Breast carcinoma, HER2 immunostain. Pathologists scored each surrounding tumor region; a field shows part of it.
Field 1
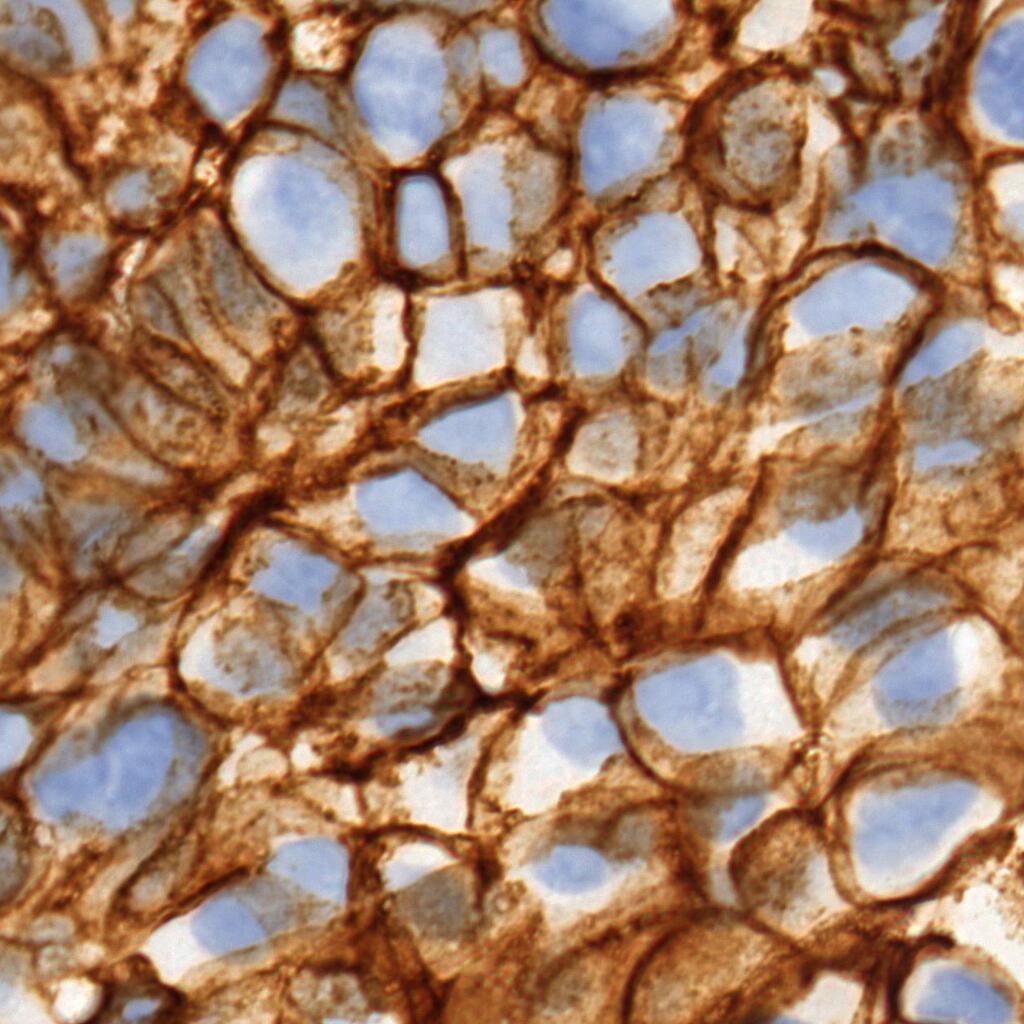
HER2 score of the region: 3+, positive.
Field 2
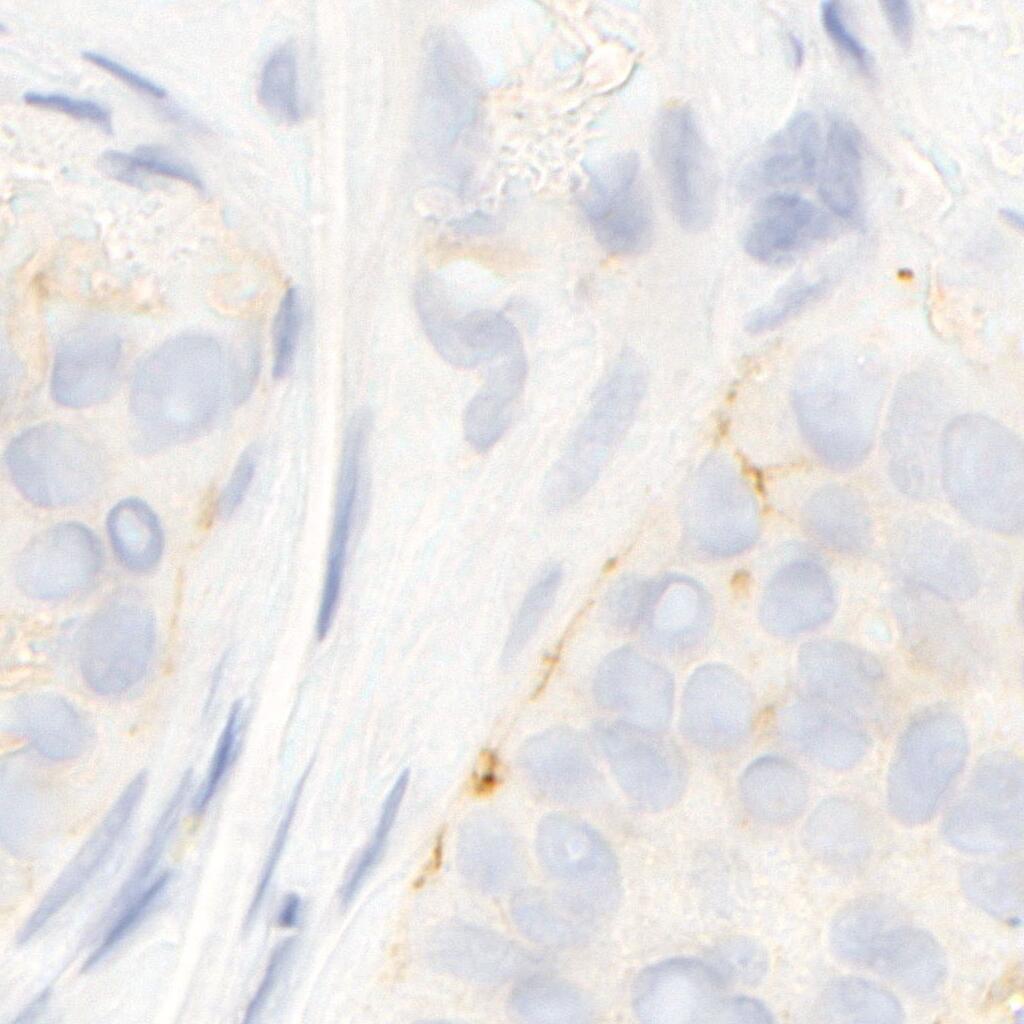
IHC score of the tumor region: 0 (negative).
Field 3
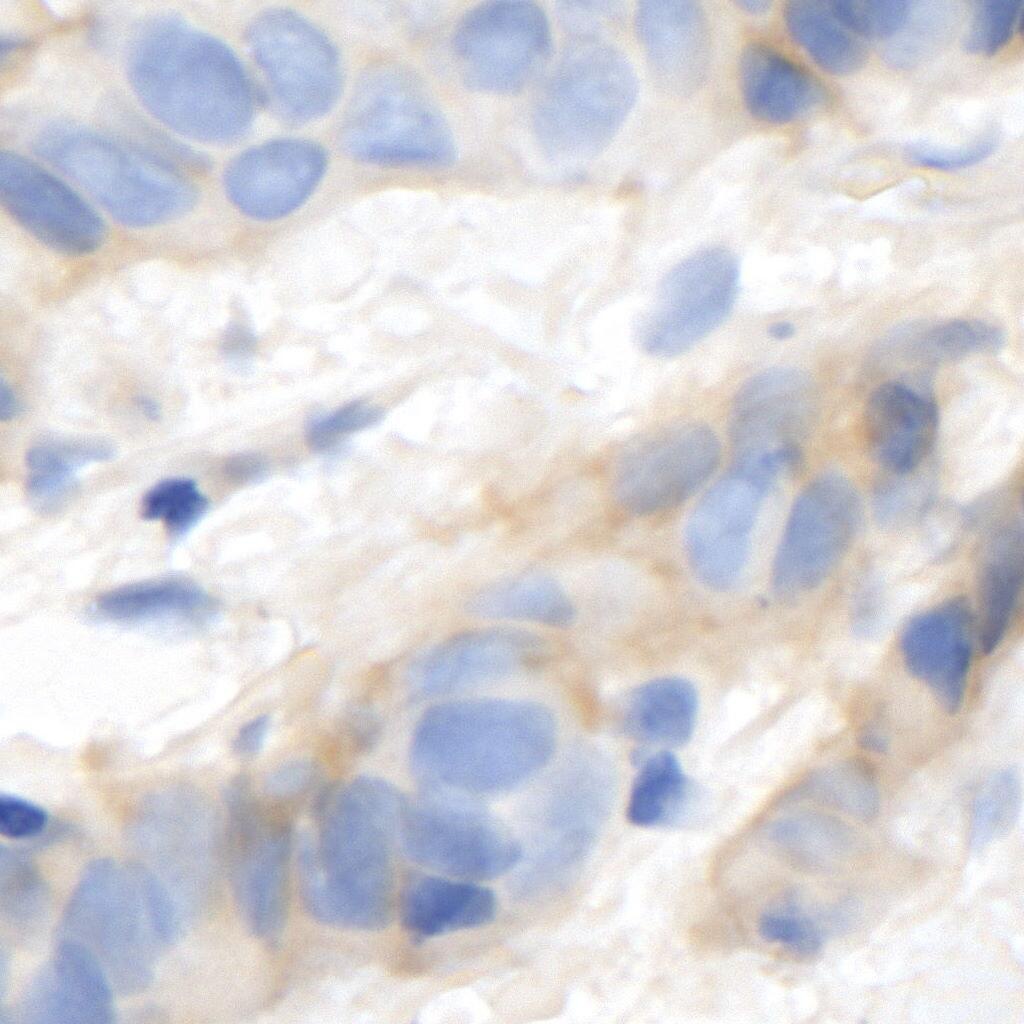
HER2 score of the region: 1+, negative.